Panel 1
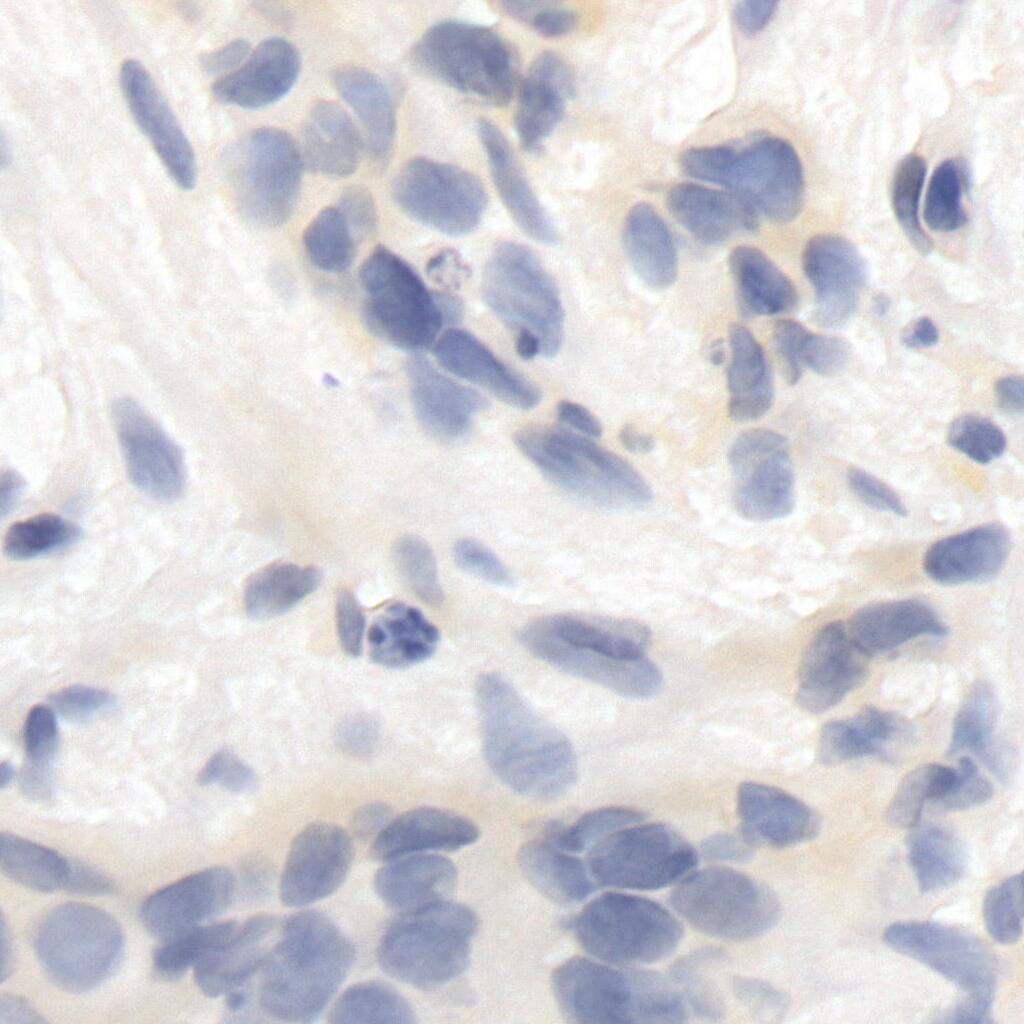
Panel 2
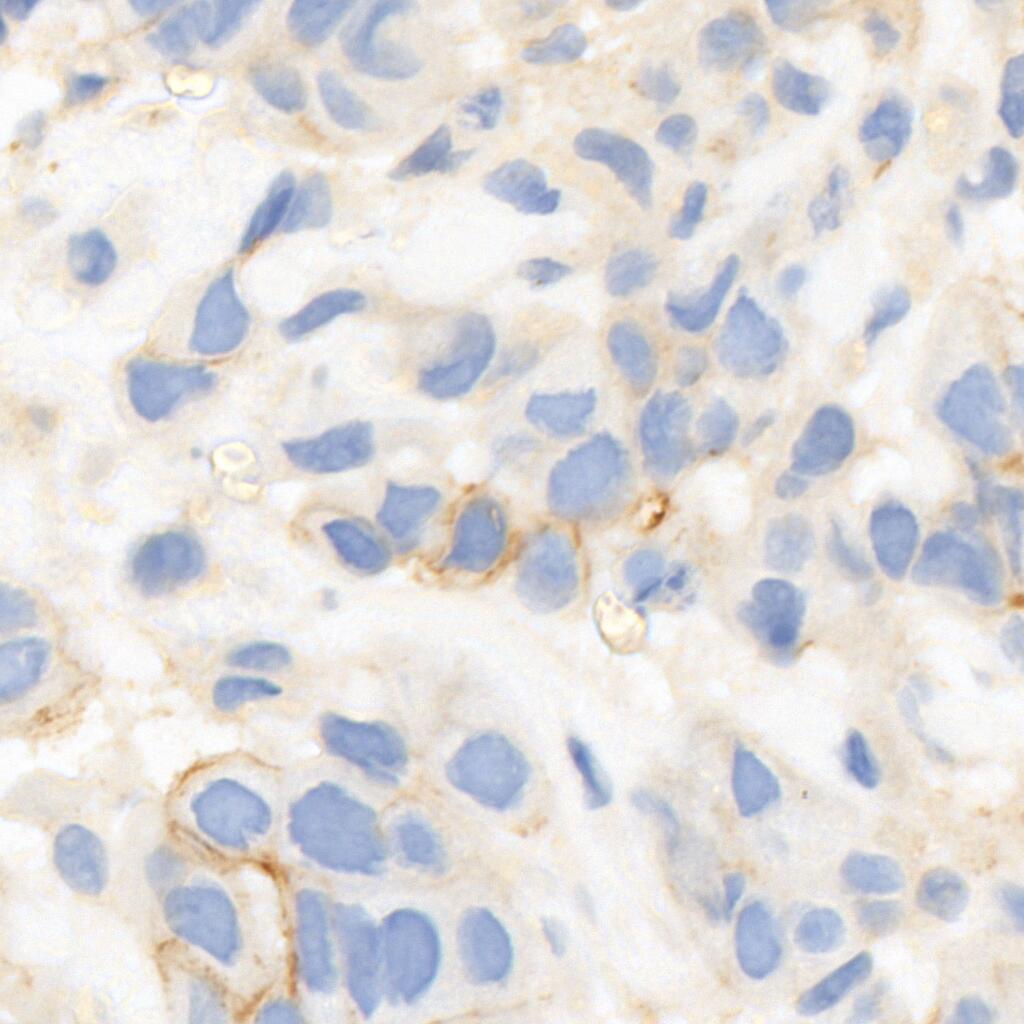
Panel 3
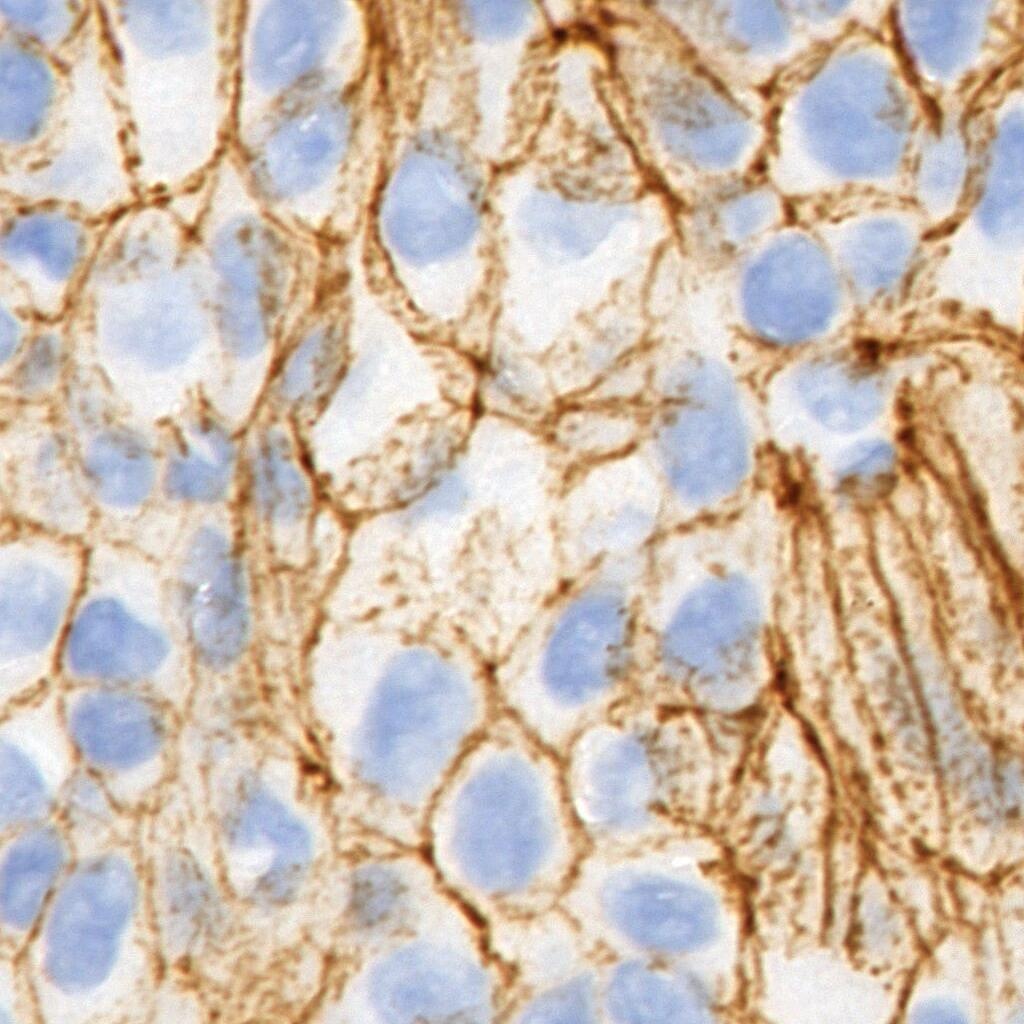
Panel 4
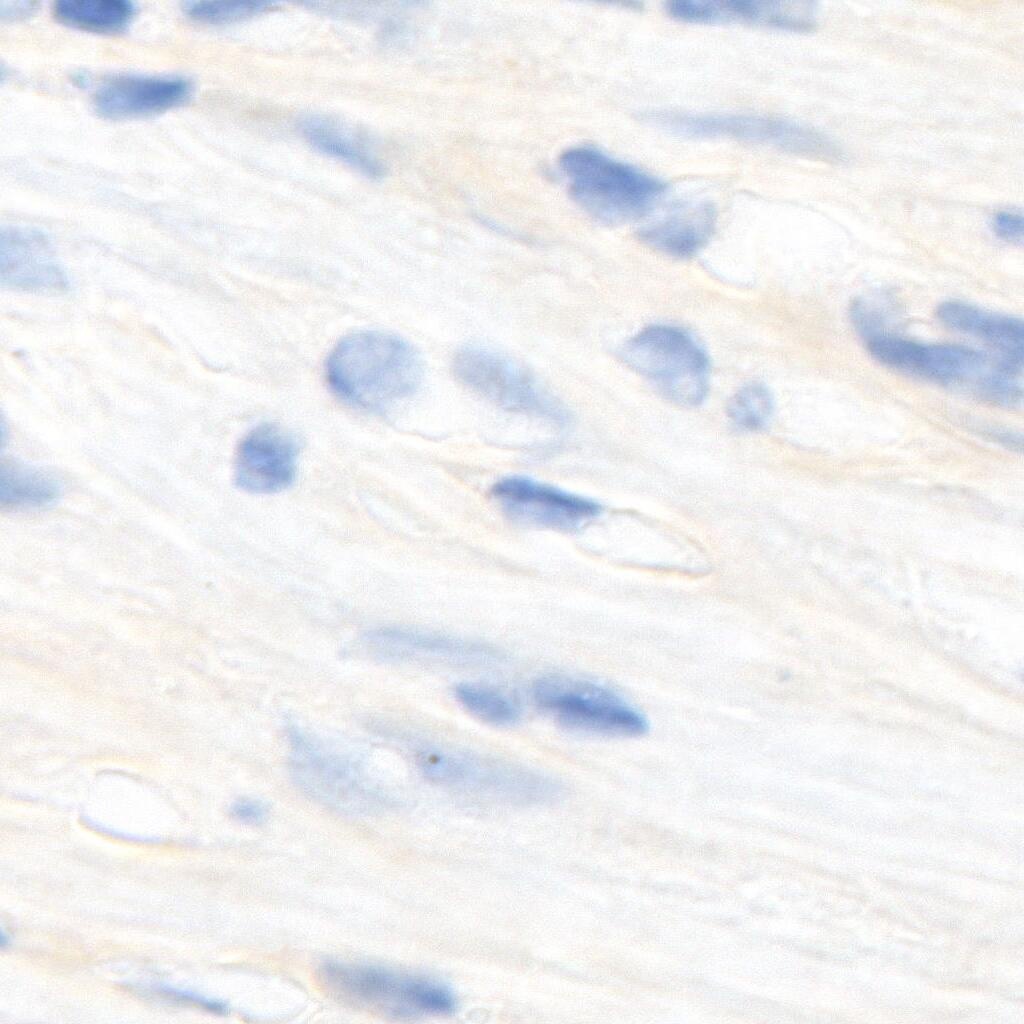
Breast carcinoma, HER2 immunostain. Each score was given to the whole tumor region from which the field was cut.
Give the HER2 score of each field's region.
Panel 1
Region's HER2 IHC score: 0 (negative).
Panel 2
HER2 score of the region: 1+ (negative).
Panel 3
The region scores 2+, a score defined as weak to moderate circumferential membrane staining in over 10% of tumor cells. The result is equivocal.
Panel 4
The region is negative for HER2 by immunohistochemistry (score 0).